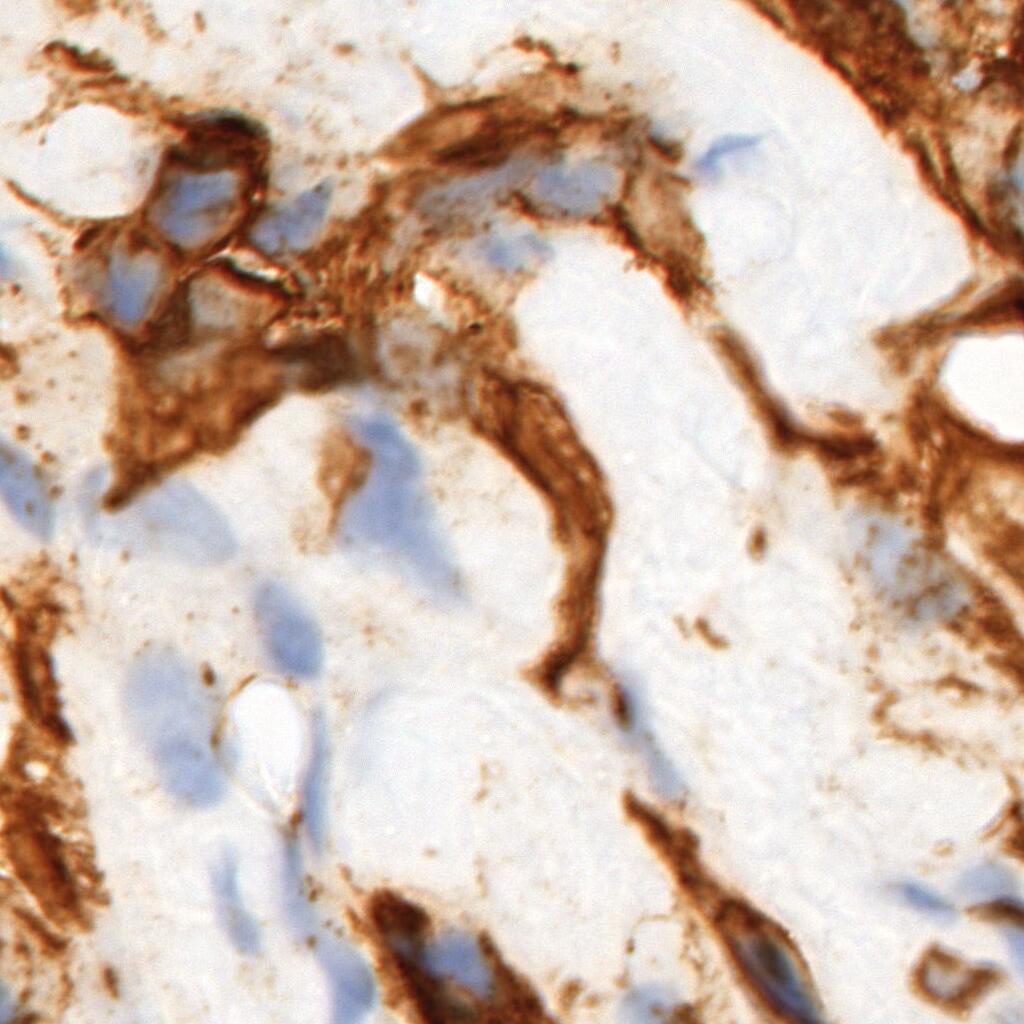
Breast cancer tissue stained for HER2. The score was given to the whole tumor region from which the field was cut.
{"region_her2_score": "3+", "interpretation": "positive"}